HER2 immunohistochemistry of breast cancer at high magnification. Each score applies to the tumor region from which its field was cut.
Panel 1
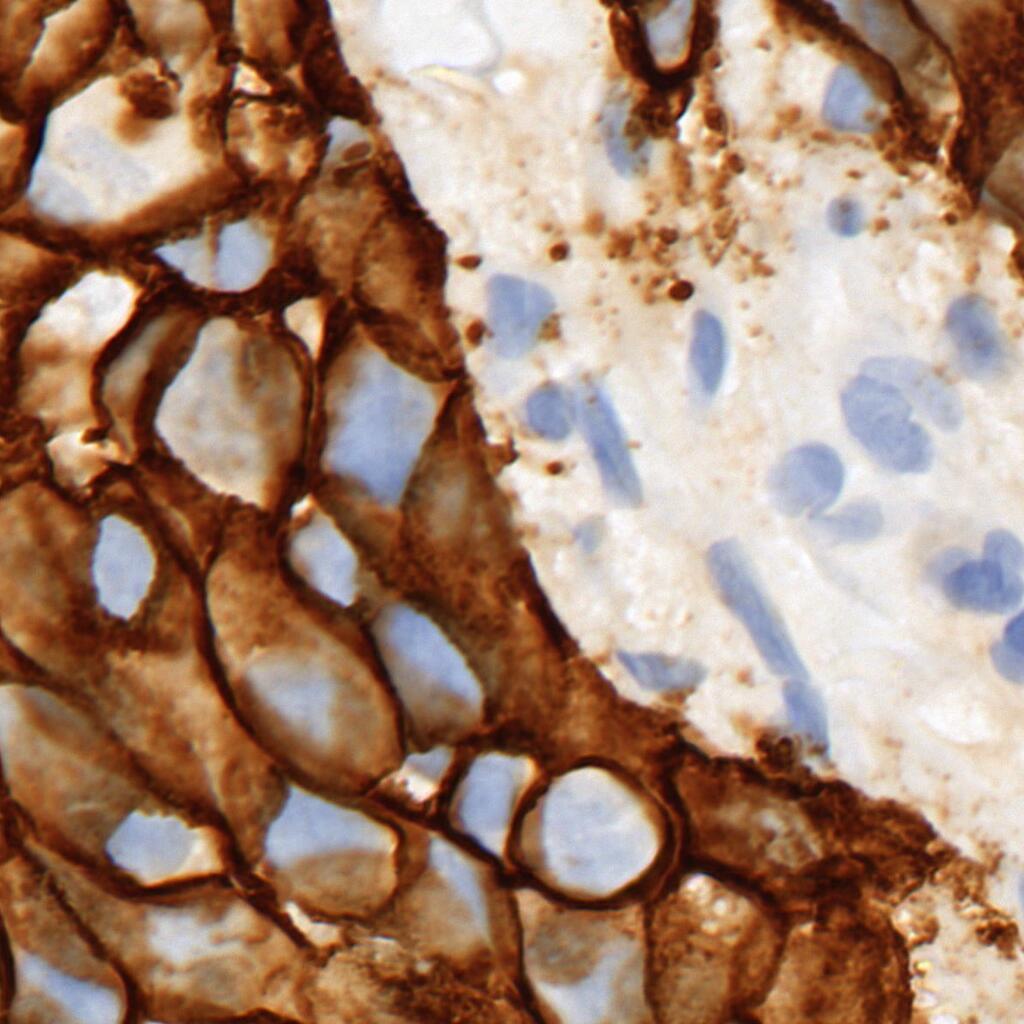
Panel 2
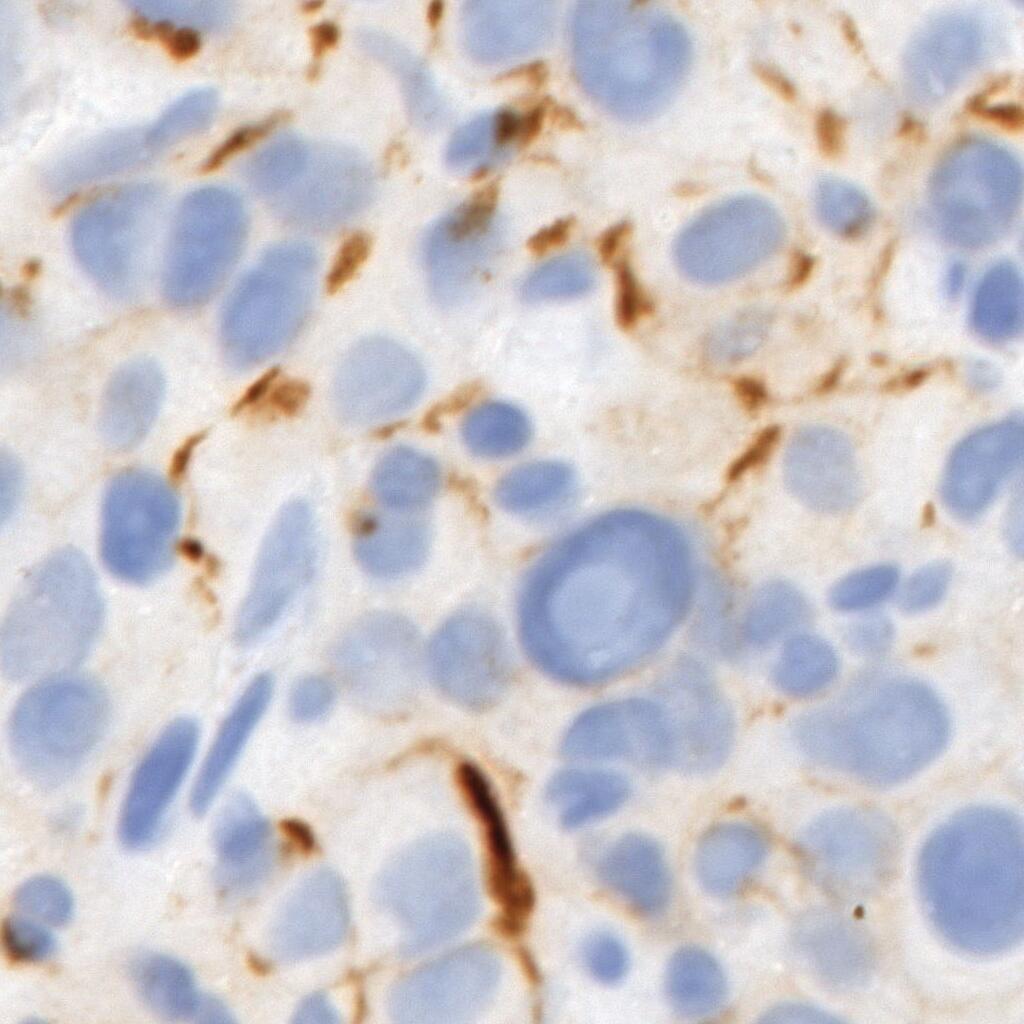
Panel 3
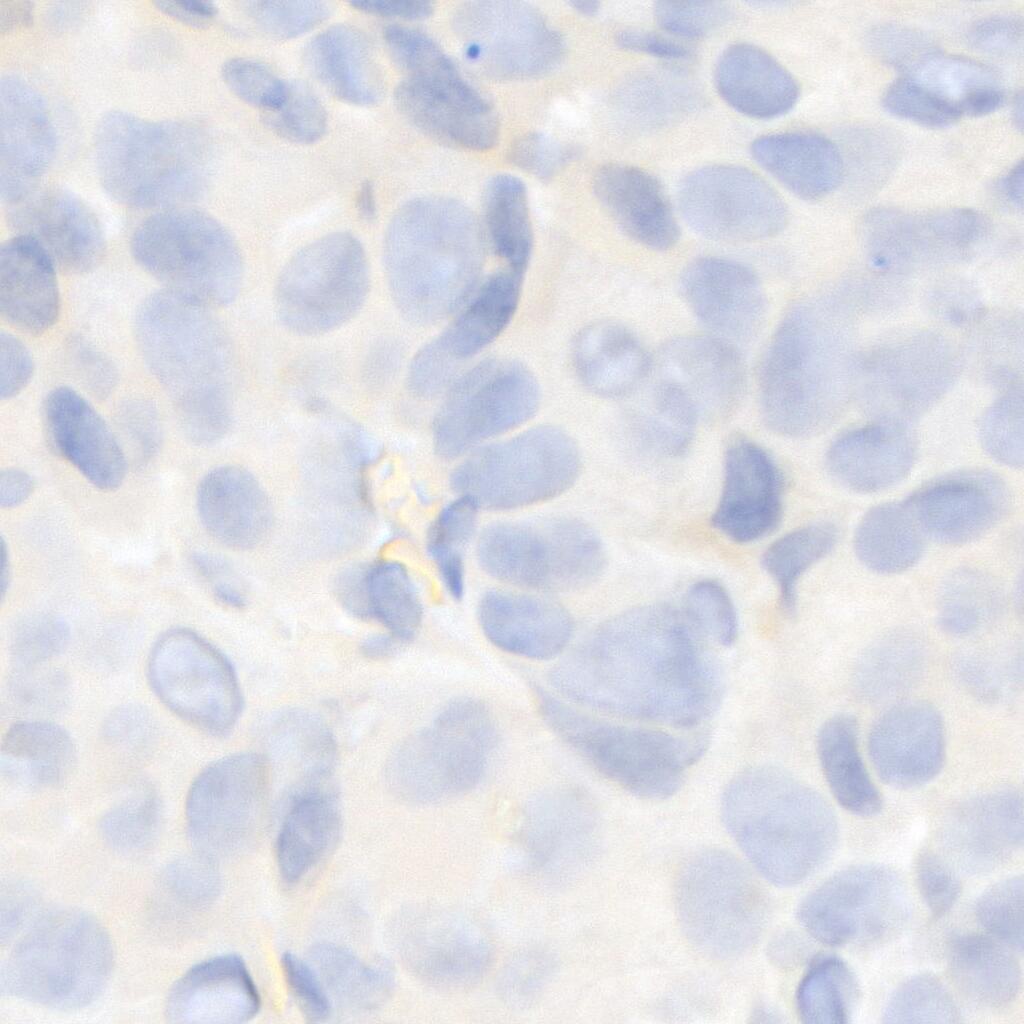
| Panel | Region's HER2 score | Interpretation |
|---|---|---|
| 1 | 3+ | positive |
| 2 | 1+ | negative |
| 3 | 0 | negative |